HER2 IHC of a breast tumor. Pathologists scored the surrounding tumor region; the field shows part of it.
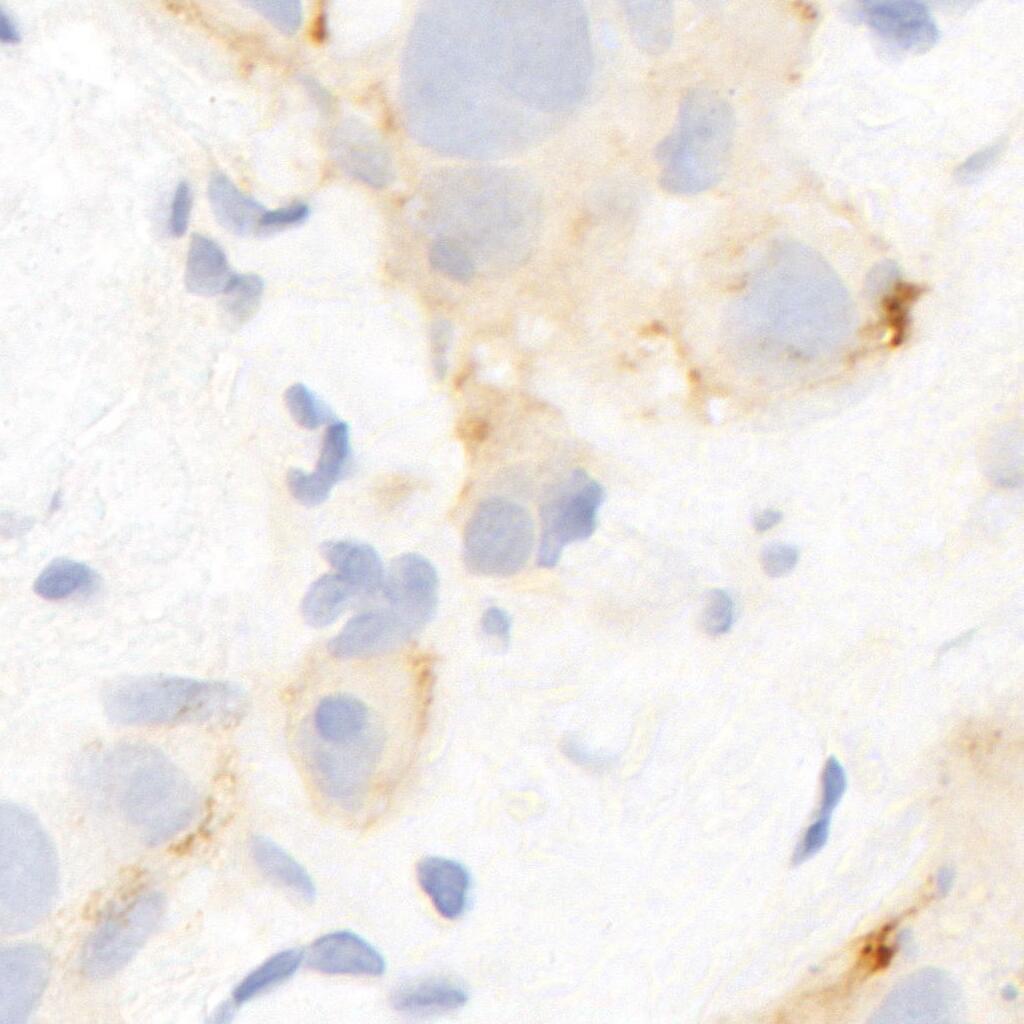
HER2 score of the region: 1+
Interpretation: negative